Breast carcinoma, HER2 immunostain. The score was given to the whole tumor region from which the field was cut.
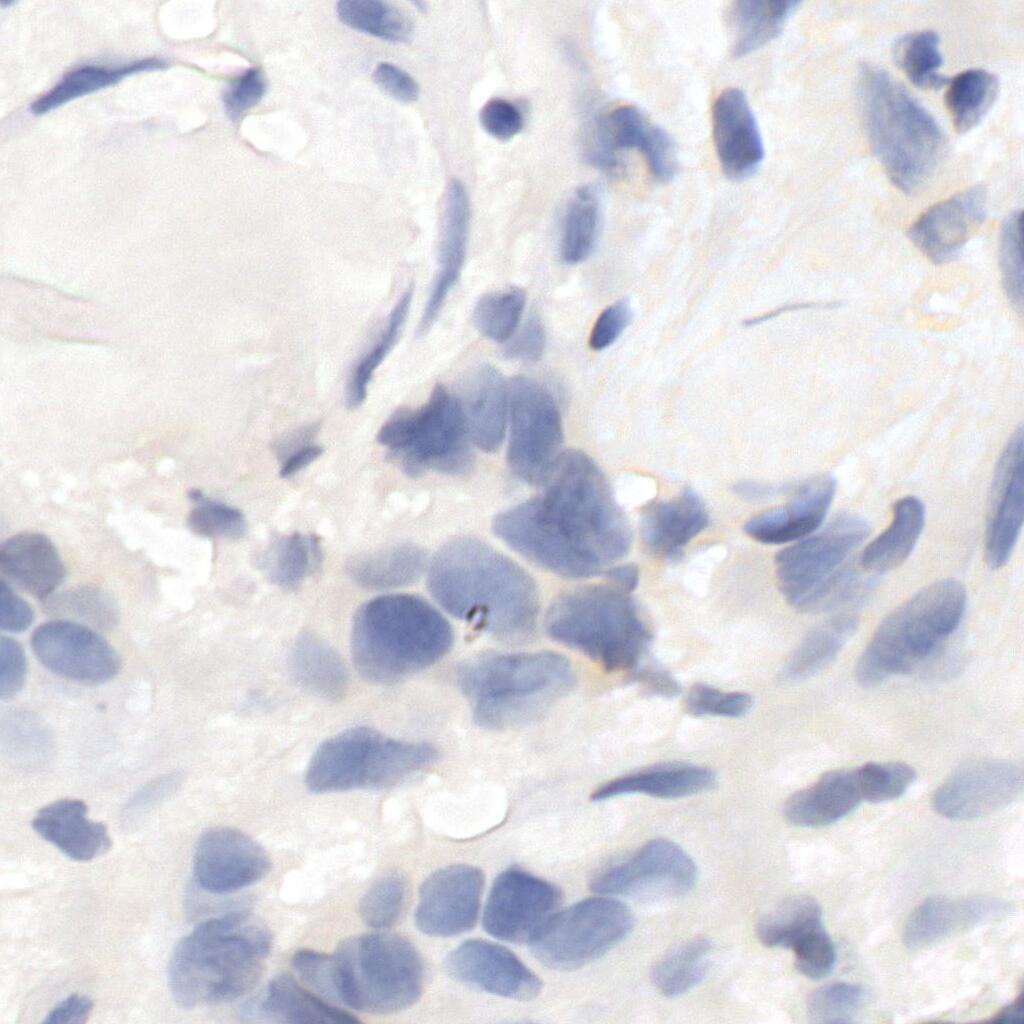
IHC score of the tumor region: 0
Interpretation: negative